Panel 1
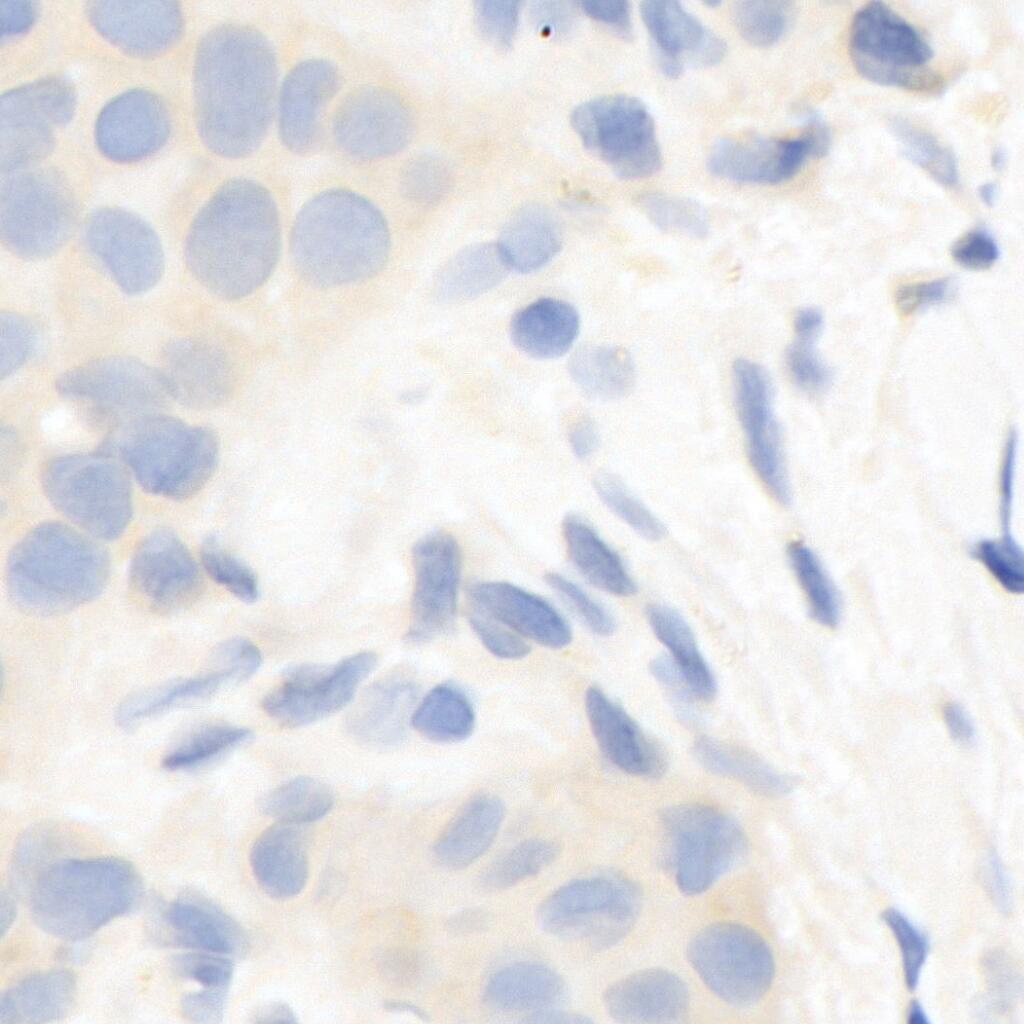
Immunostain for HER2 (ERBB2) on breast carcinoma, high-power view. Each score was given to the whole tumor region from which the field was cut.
{"region_her2_score": "0", "interpretation": "negative"}
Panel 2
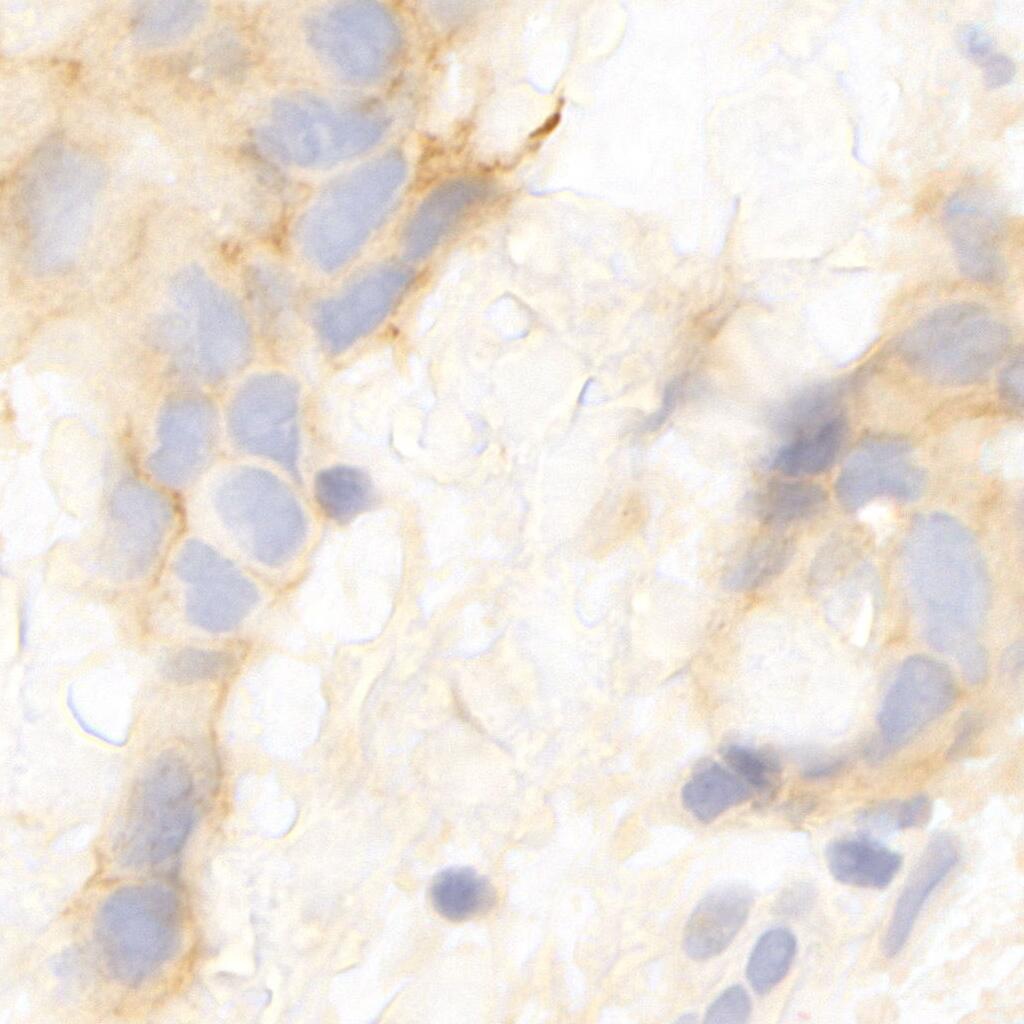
{"region_her2_score": "1+", "interpretation": "negative"}
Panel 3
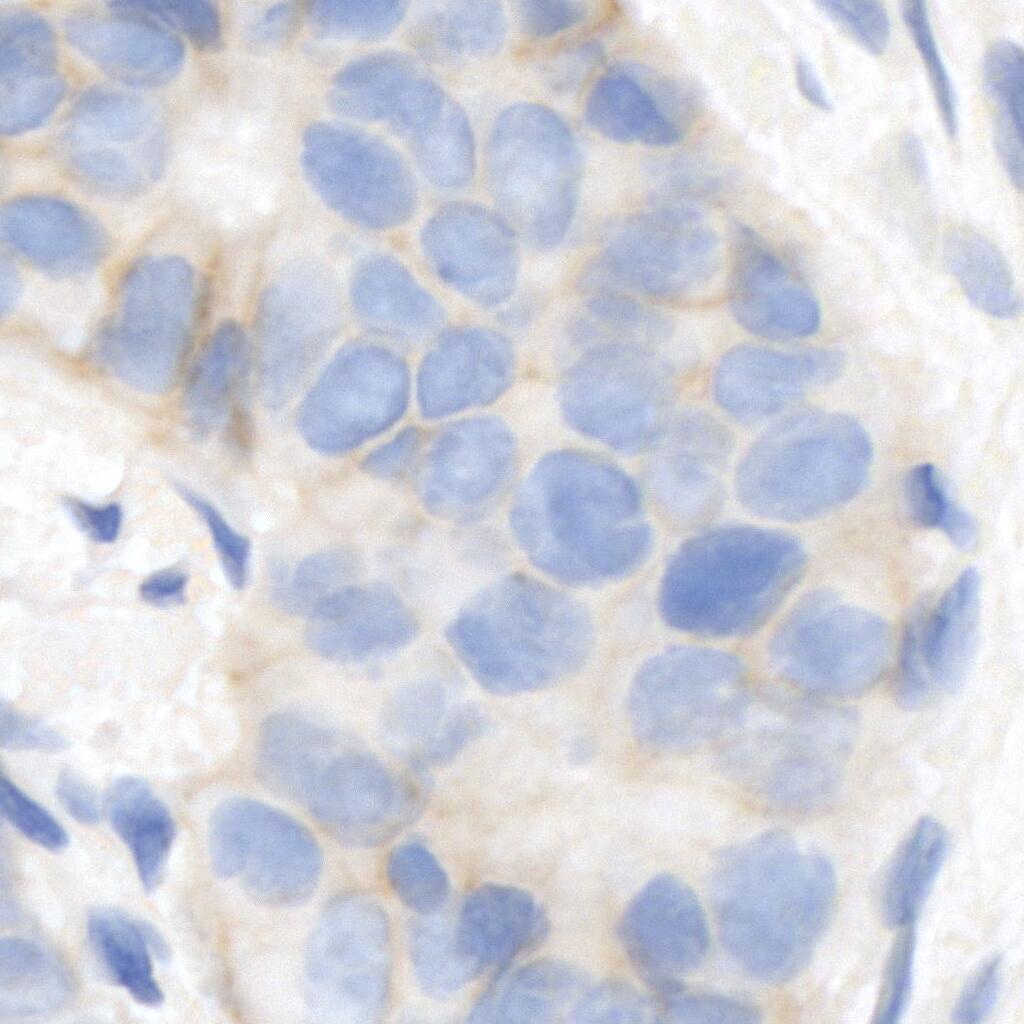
{"region_her2_score": "1+", "interpretation": "negative"}